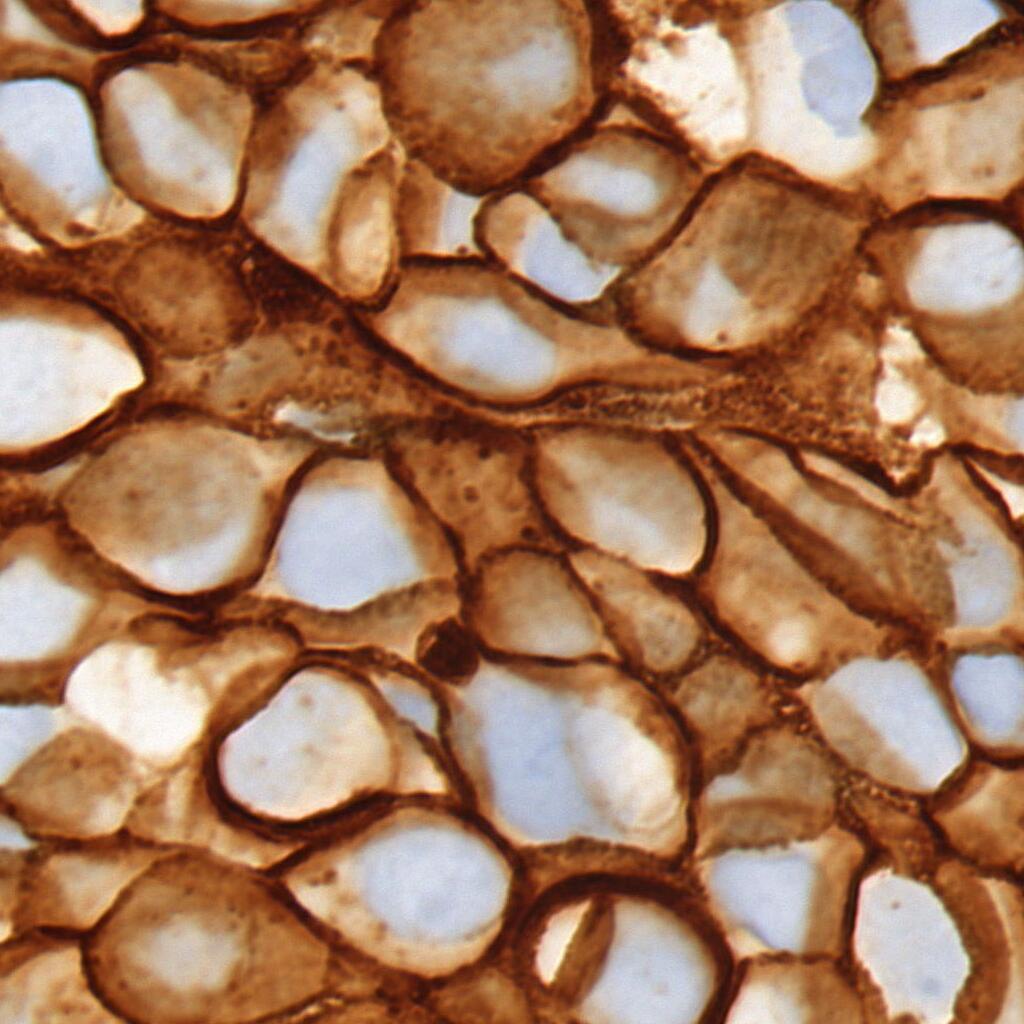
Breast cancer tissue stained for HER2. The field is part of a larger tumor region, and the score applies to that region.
IHC score of the tumor region: 3+
Interpretation: positive